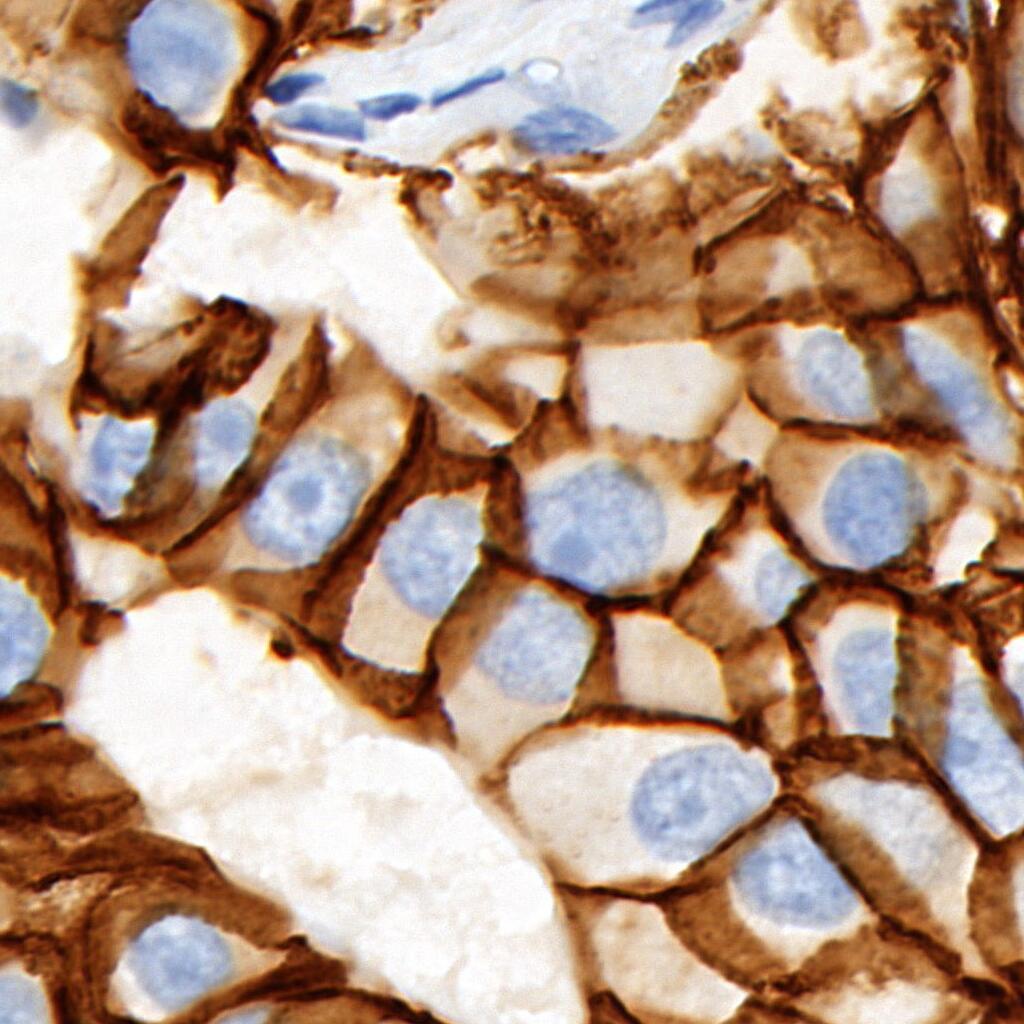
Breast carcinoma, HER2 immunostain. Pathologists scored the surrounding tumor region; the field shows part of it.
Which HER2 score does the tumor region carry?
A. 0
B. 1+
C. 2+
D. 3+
D. 3+